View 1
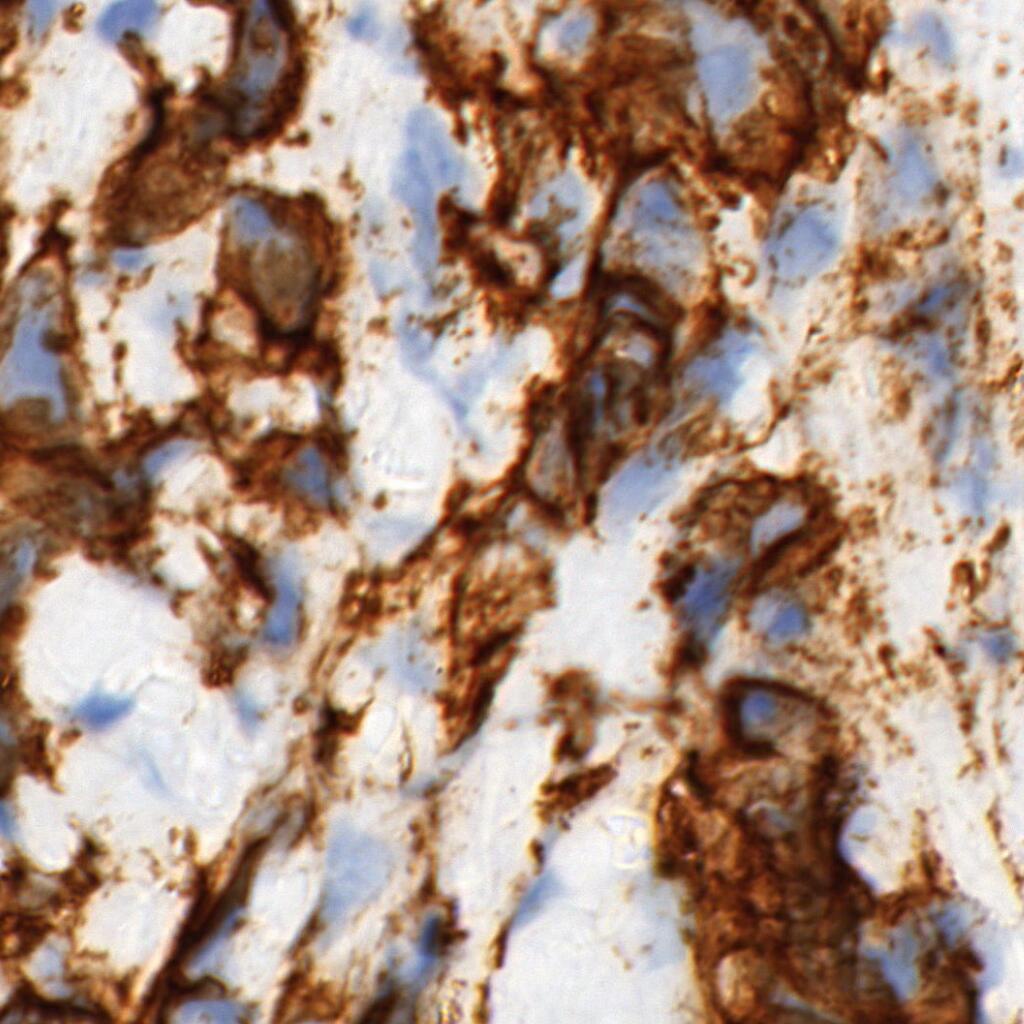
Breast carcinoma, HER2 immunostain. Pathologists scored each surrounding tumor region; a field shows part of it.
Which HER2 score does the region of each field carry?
IHC score of the tumor region: 3+ (positive).
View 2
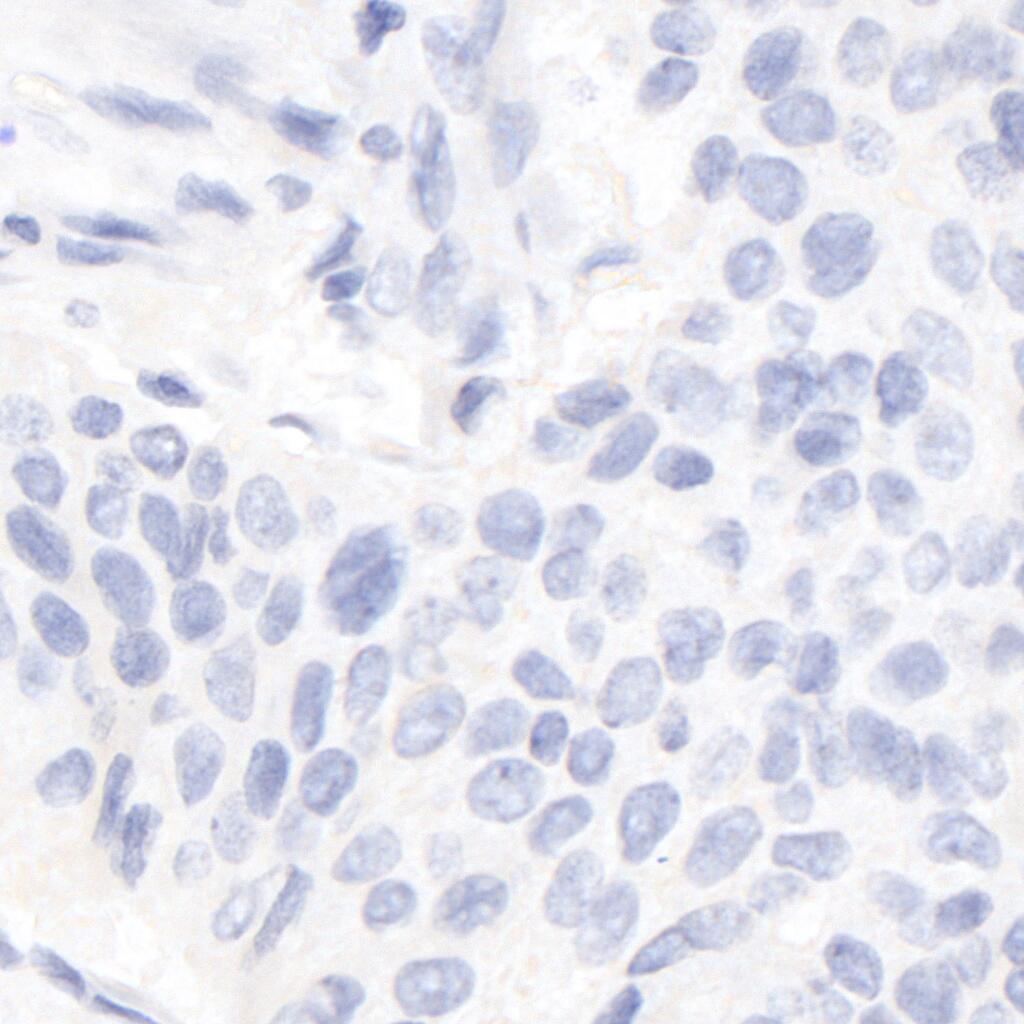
Region's HER2 IHC score: 0, negative.